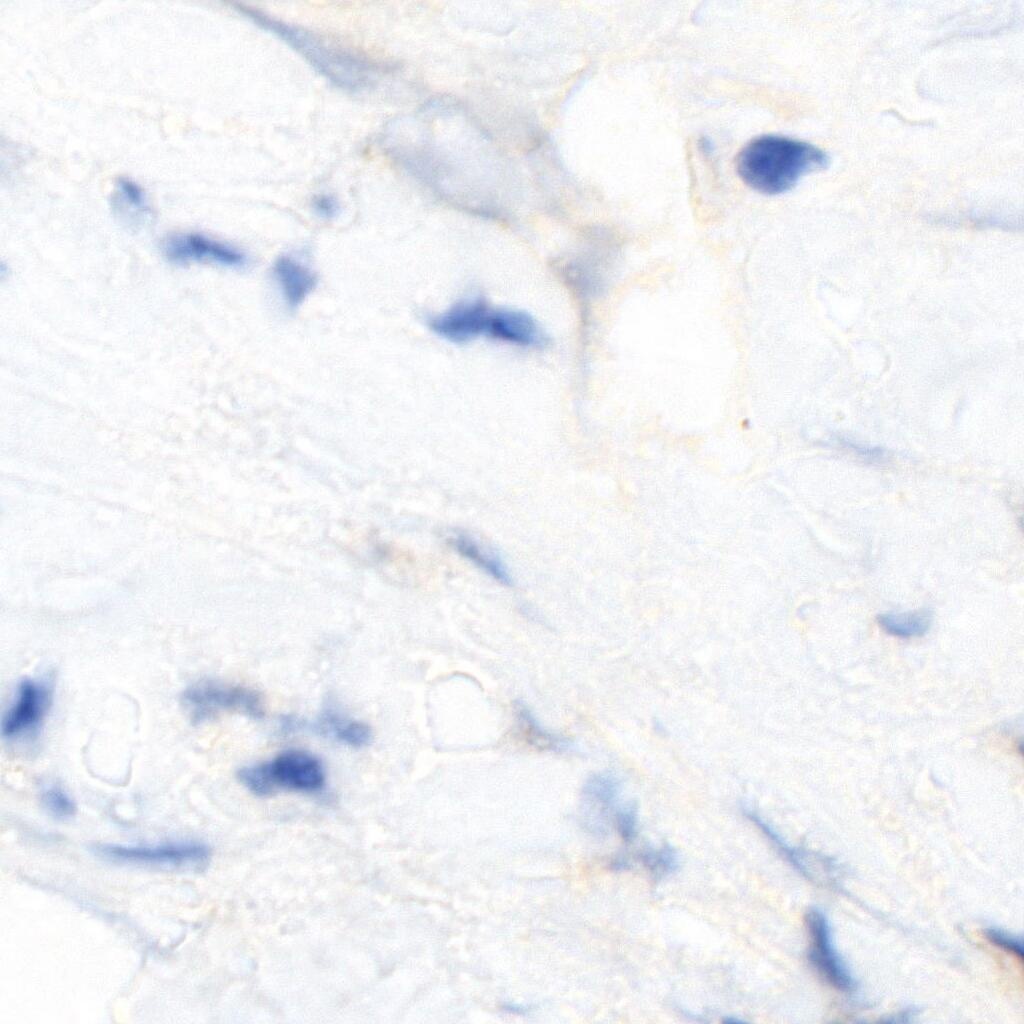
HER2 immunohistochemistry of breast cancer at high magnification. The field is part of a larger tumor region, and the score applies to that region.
IHC score of the tumor region: 0 (negative).